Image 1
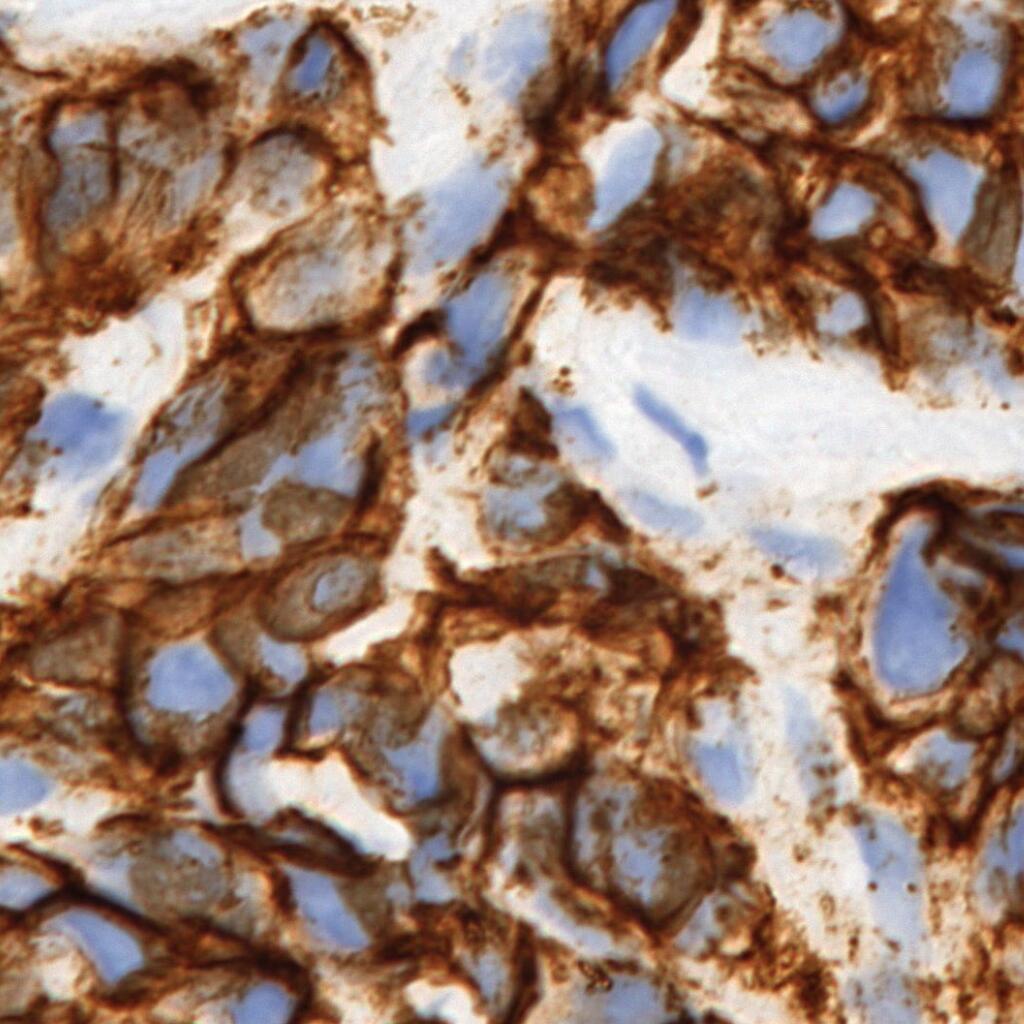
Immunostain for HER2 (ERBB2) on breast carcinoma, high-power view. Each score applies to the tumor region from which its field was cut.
The region scores 3+, a score defined as strong, complete circumferential membrane staining in more than 10% of tumor cells. The result is positive.
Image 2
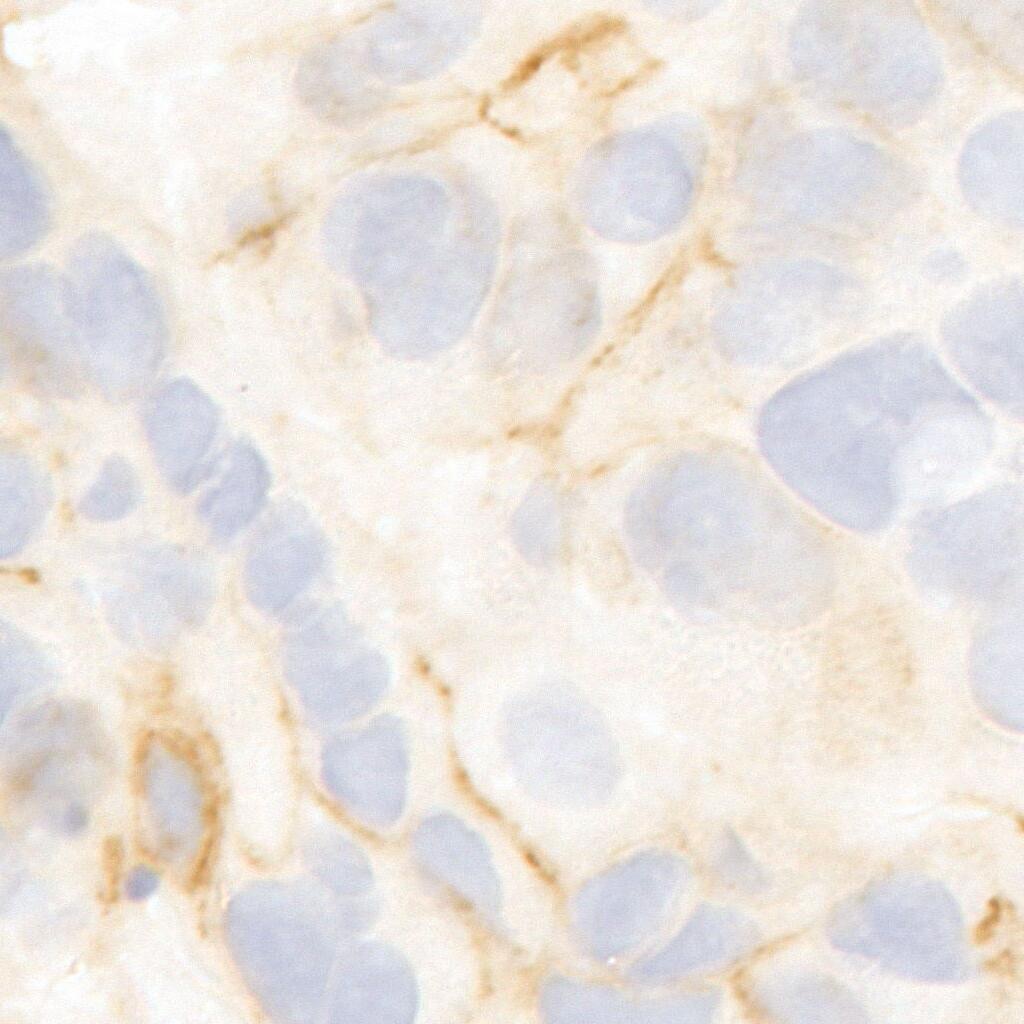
The region scores 1+, a score defined as faint or weak, incomplete membrane staining. The result is negative.
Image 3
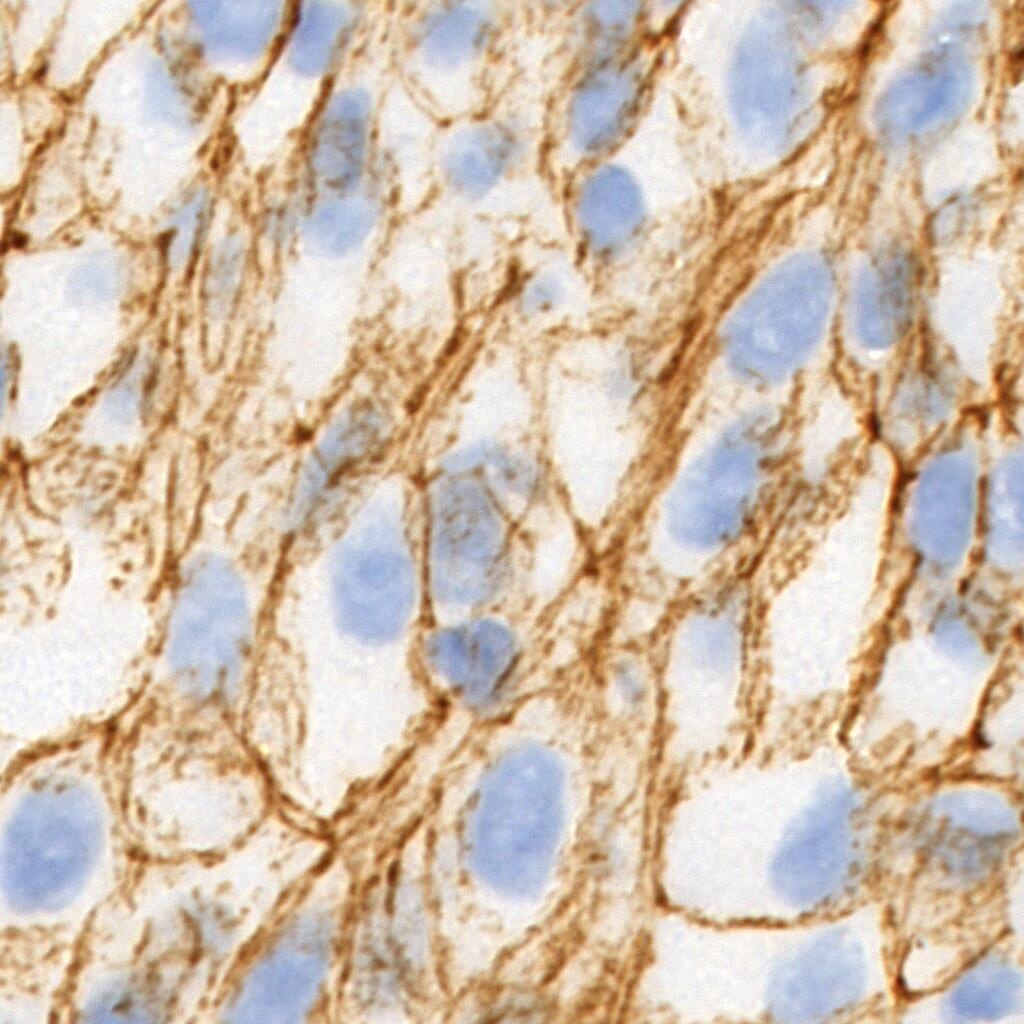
The region scores 2+, a score defined as weak to moderate complete membrane staining in more than 10% of tumor cells. The result is equivocal.